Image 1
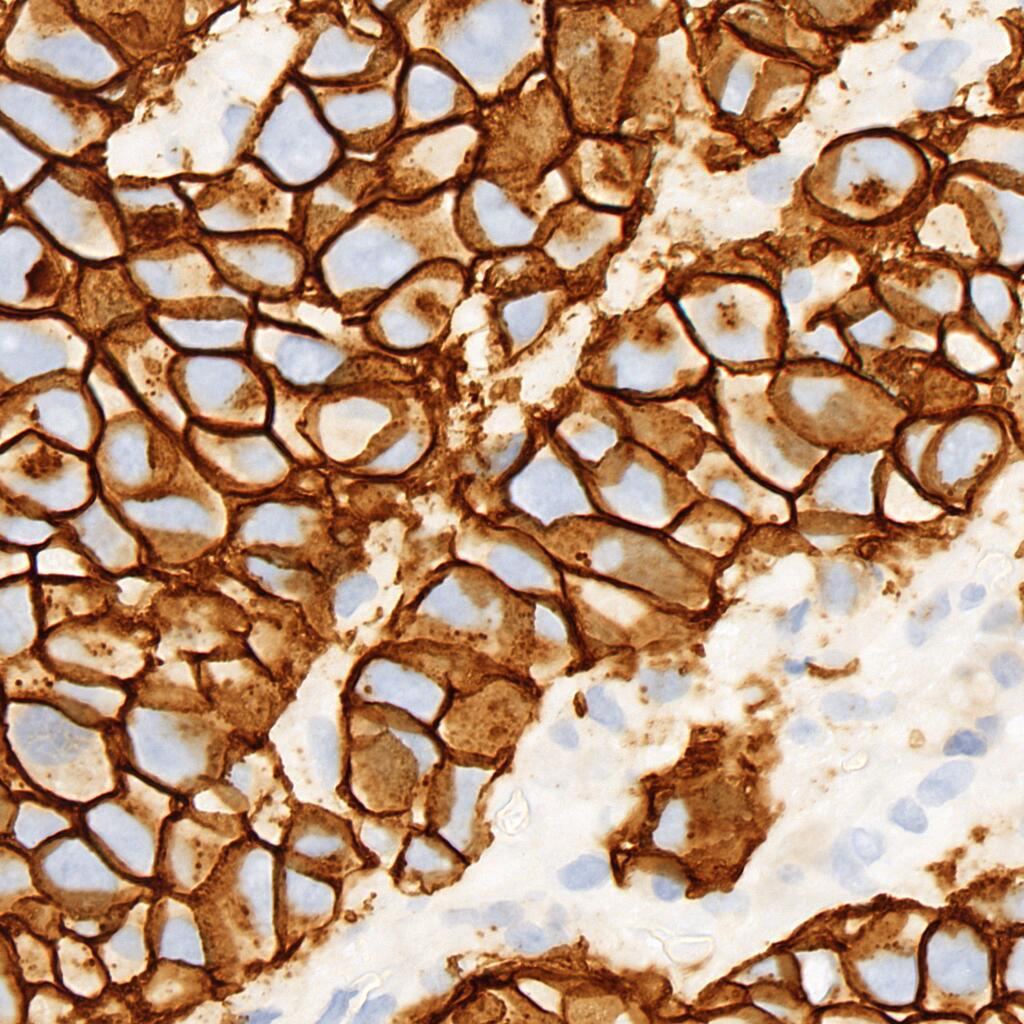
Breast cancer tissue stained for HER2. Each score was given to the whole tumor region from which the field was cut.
IHC score of the tumor region: 3+
Interpretation: positive
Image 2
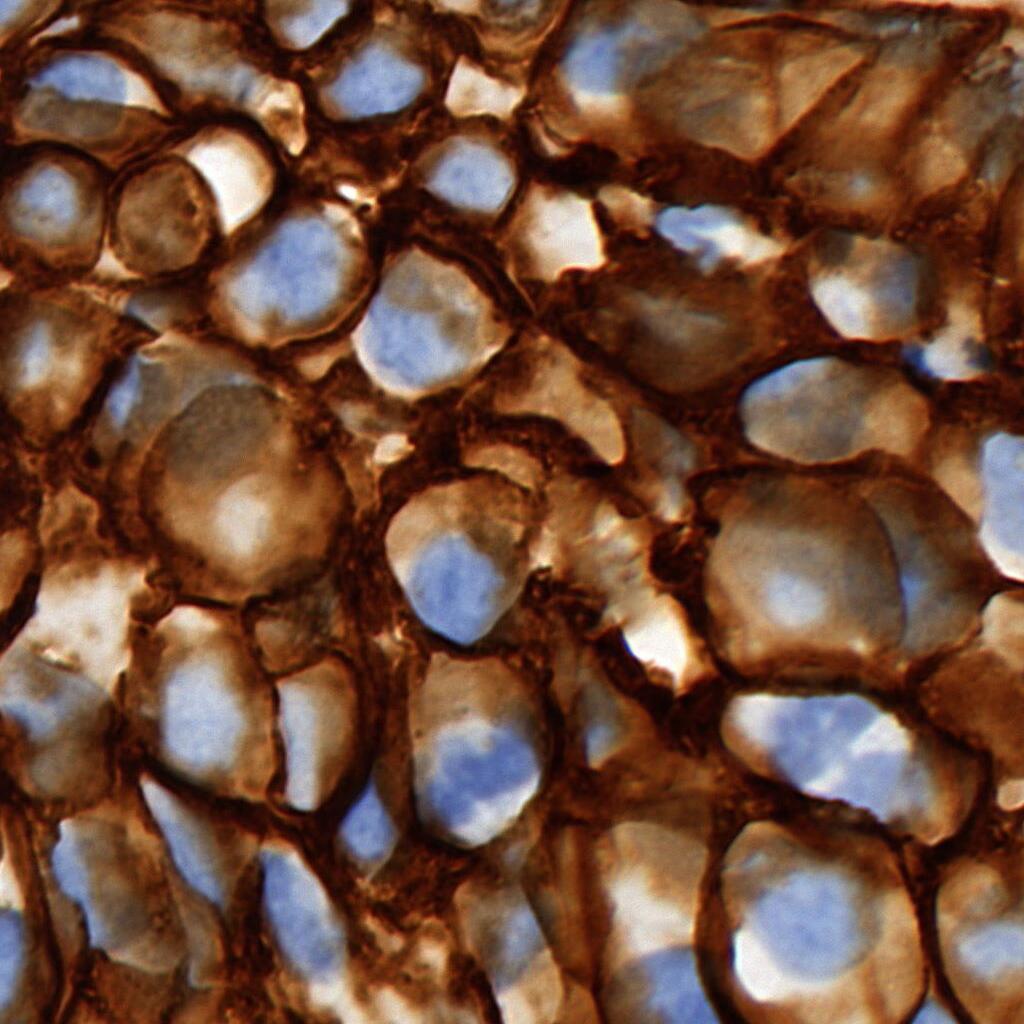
HER2 score of the region: 3+
Interpretation: positive